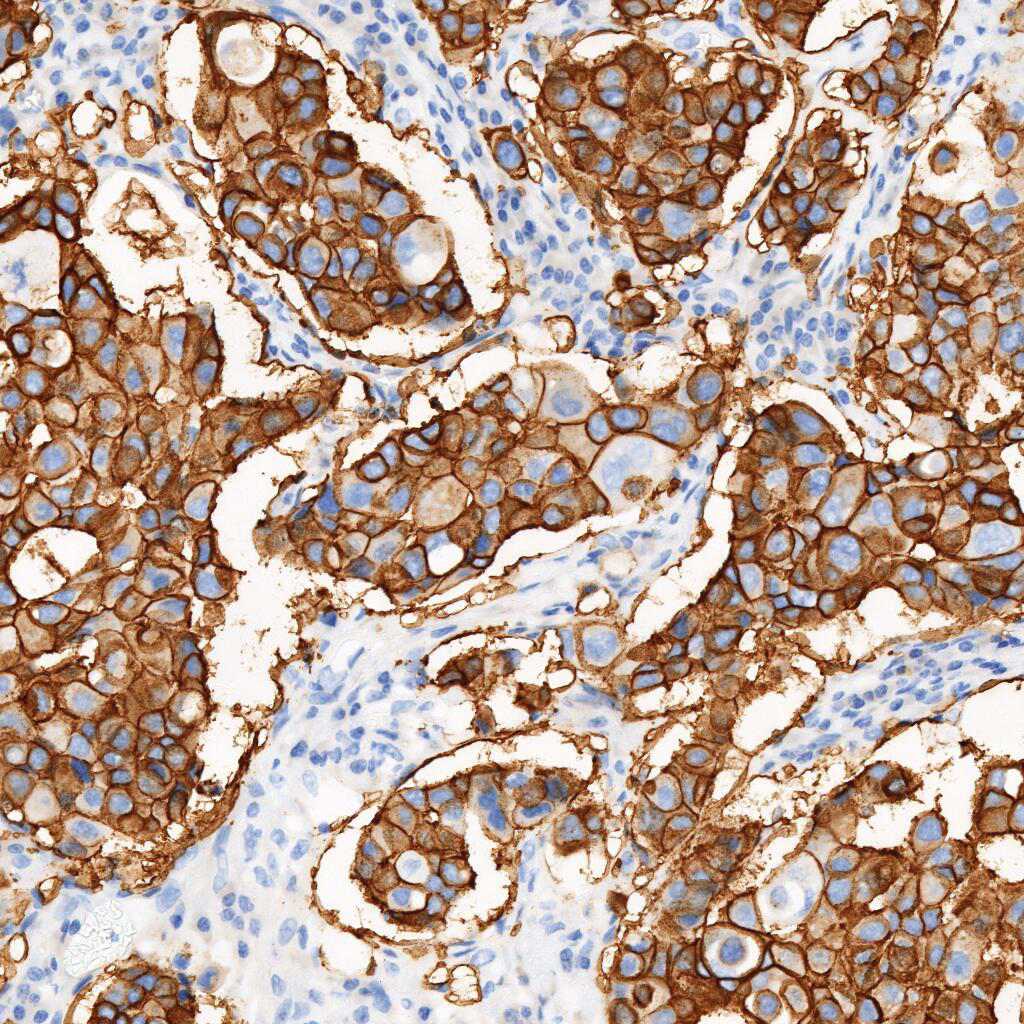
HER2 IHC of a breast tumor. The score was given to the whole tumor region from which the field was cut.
The region scores 3+, which is positive.